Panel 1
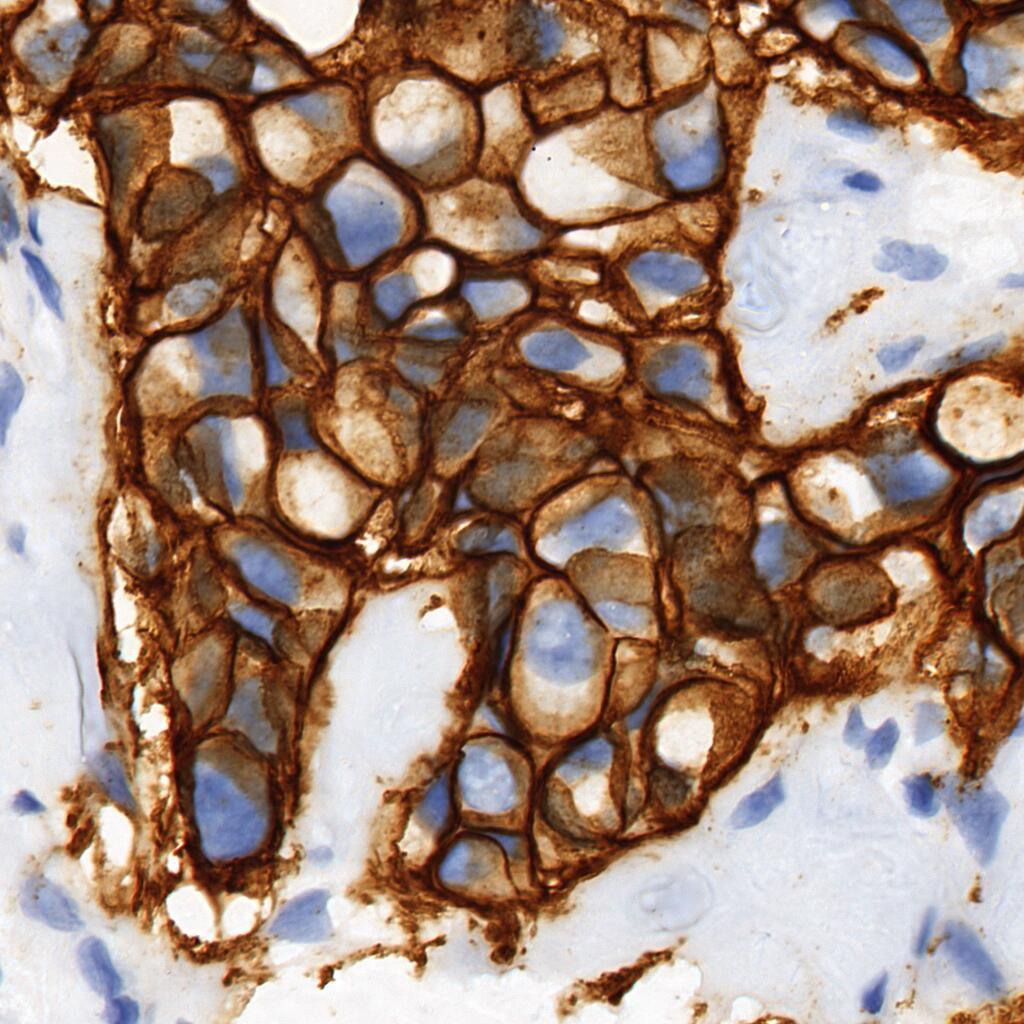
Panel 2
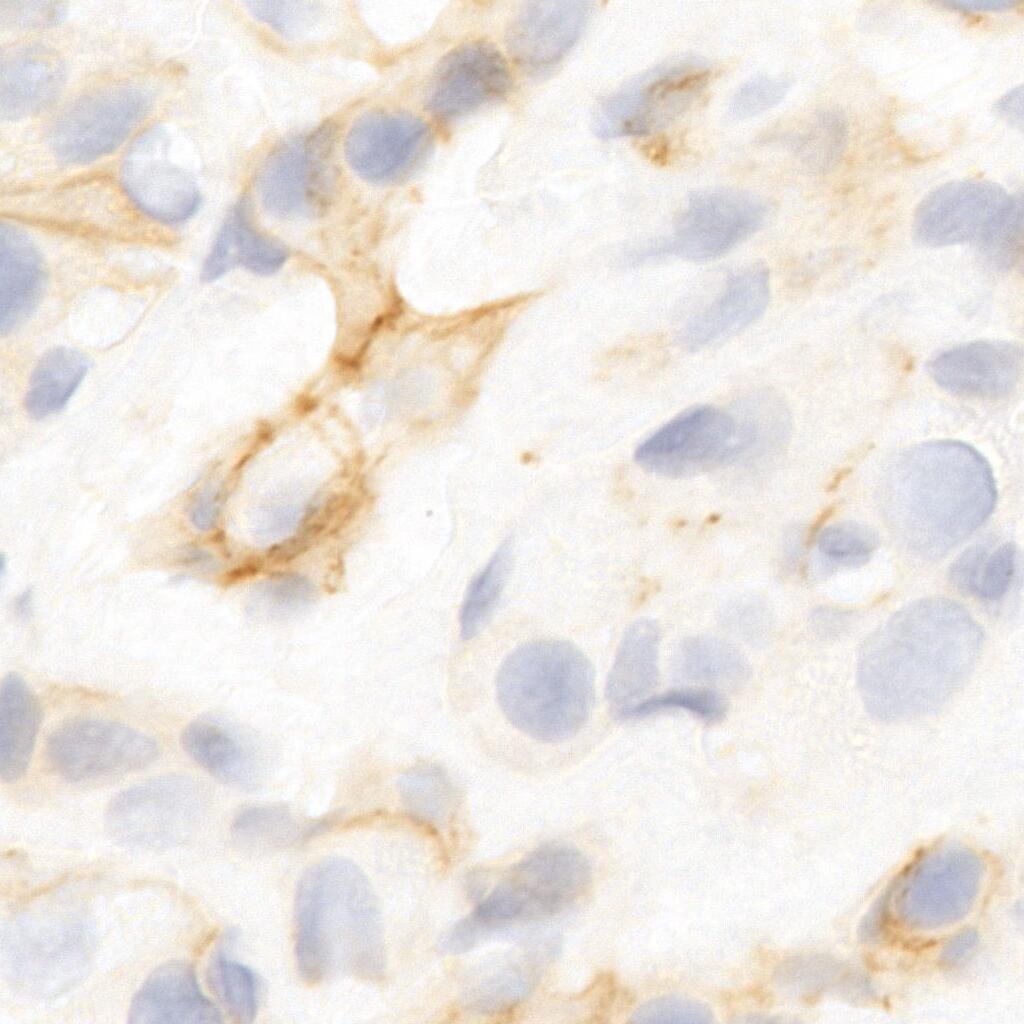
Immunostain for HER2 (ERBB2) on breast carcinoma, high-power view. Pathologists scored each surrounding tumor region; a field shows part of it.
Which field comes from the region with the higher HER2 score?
The region of Panel 1 (3+) scores higher than the region of Panel 2 (1+).
Panel 1: positive.
Panel 2: negative.